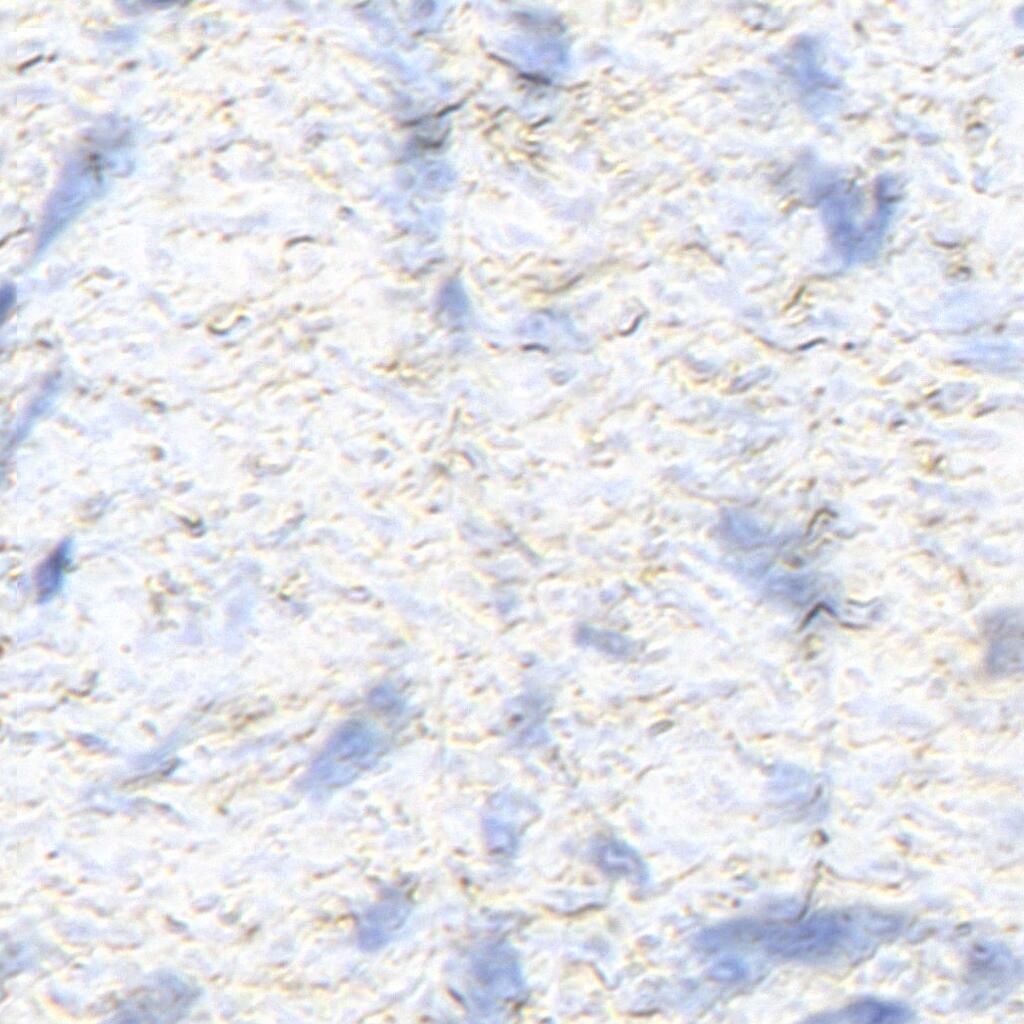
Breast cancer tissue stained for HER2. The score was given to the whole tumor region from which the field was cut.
IHC score of the tumor region: 0 (negative). One field does not decide a patient's score, which is read over all tumor cells in the specimen.